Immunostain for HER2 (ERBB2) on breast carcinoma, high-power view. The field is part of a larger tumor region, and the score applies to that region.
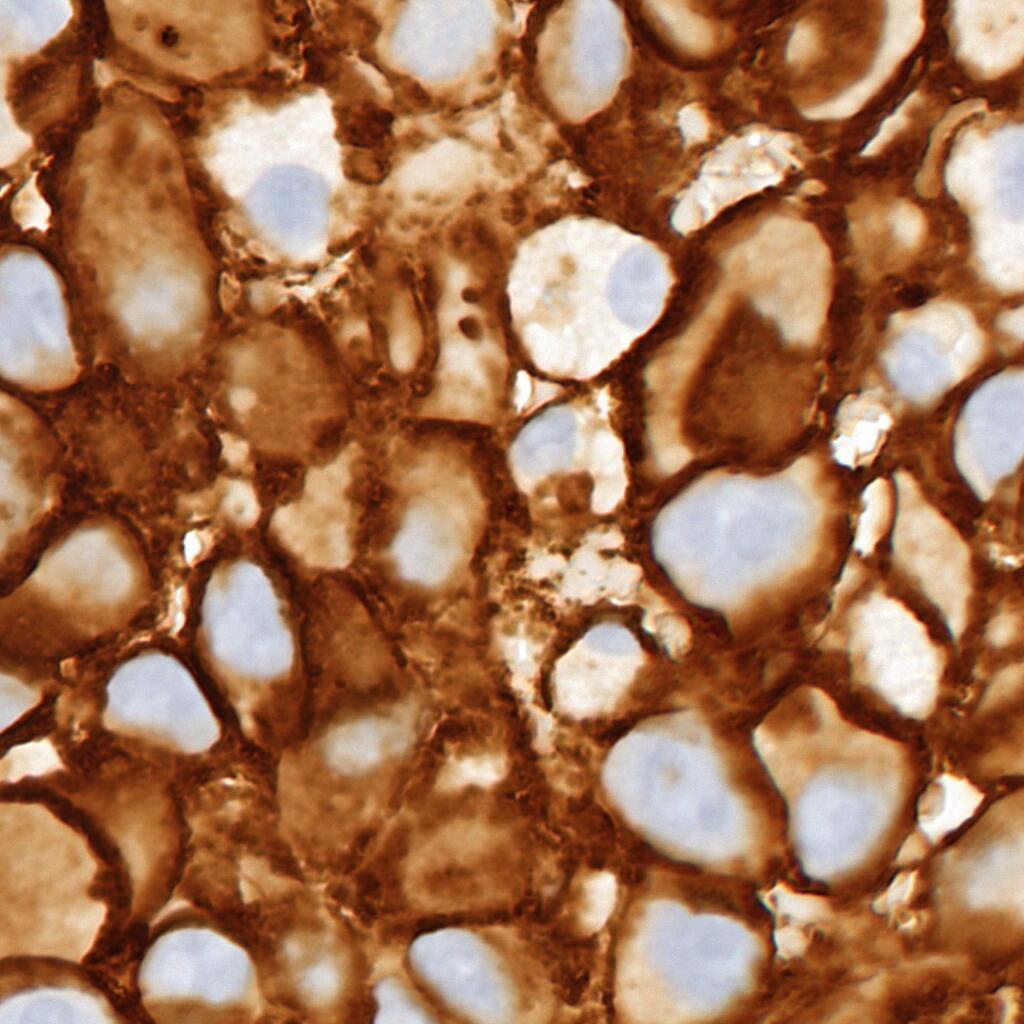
Region's HER2 IHC score: 3+, positive. A patient's HER2 score is read over the whole tumor, not one field.